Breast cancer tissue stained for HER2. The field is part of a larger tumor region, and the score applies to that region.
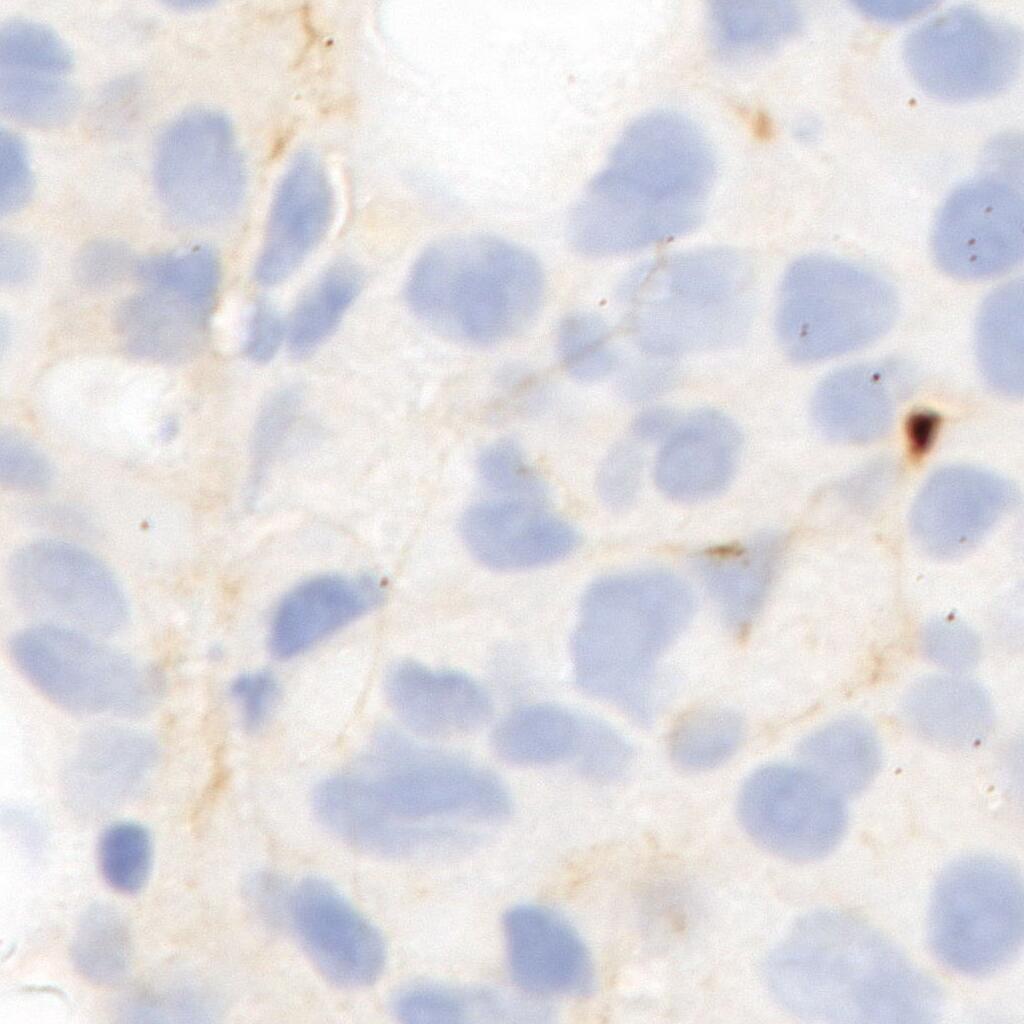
IHC score of the tumor region: 1+
Interpretation: negative